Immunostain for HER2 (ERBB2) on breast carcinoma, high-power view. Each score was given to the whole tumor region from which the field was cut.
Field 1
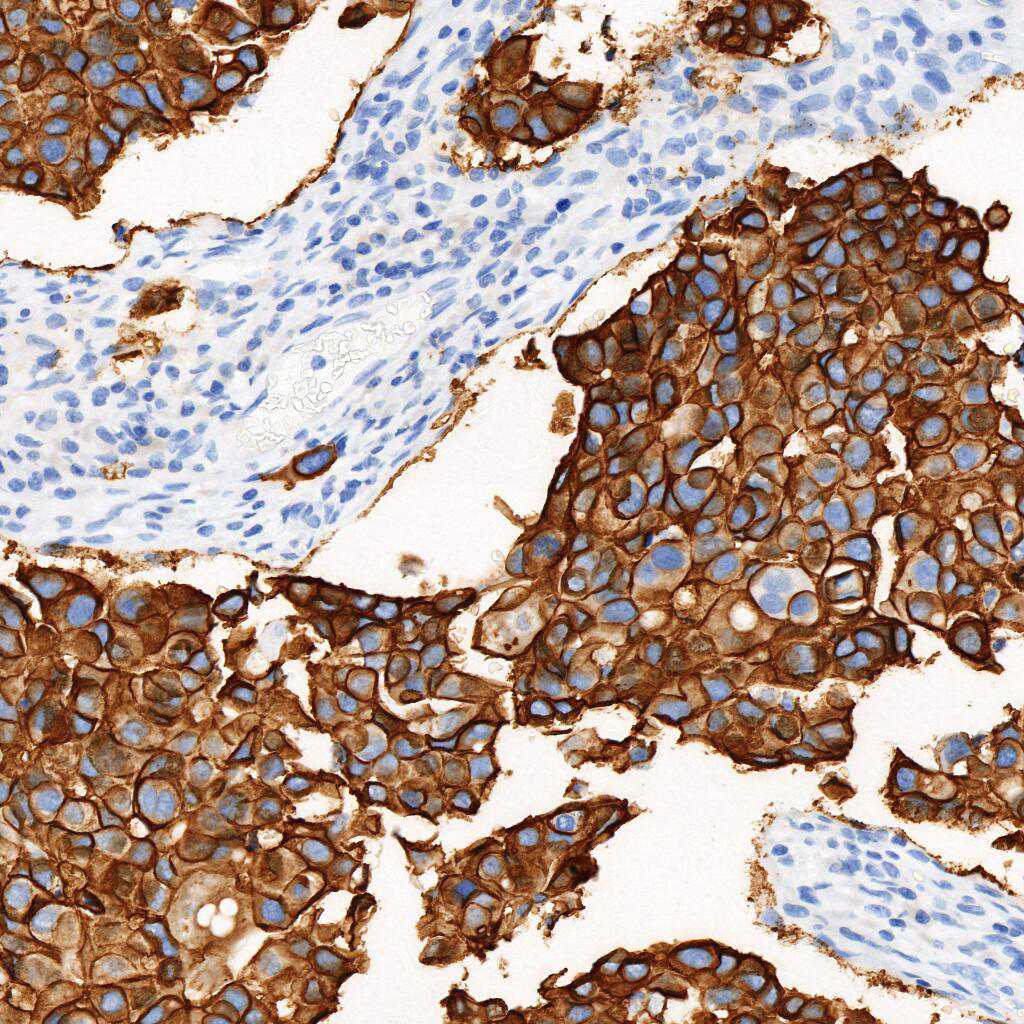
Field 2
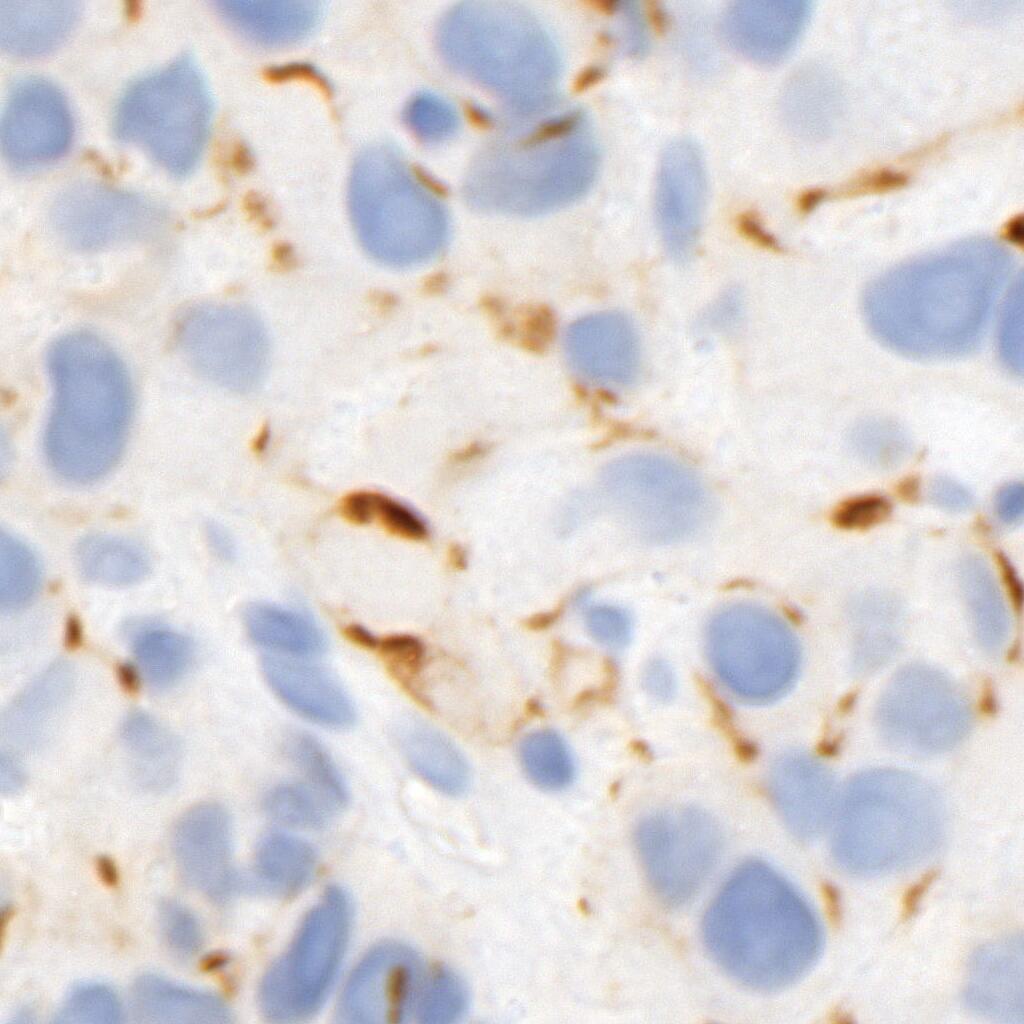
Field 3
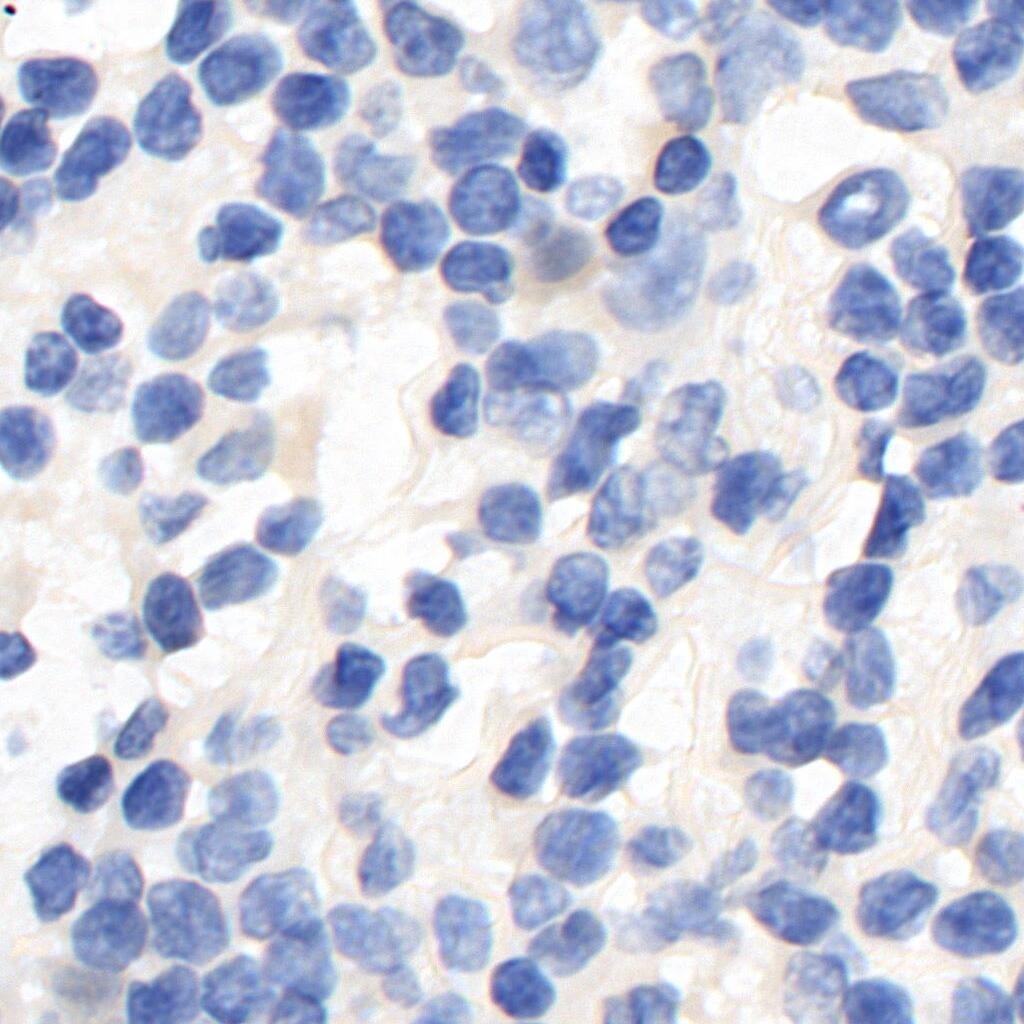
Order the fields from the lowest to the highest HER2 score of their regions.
Field 3 (0), Field 2 (1+), Field 1 (3+).
Field 1: positive.
Field 2: negative.
Field 3: negative.